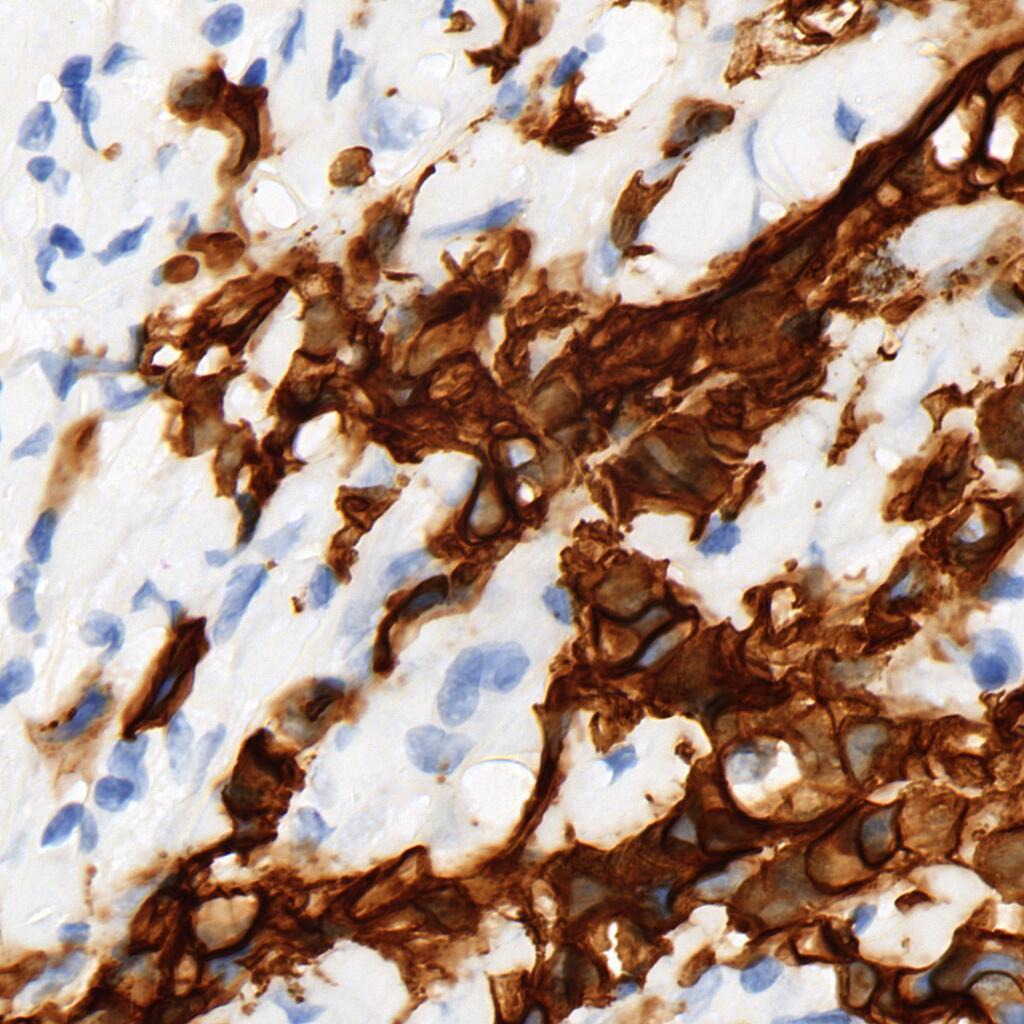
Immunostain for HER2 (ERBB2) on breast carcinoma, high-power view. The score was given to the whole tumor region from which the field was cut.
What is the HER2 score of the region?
The region scores 3+, which is positive.